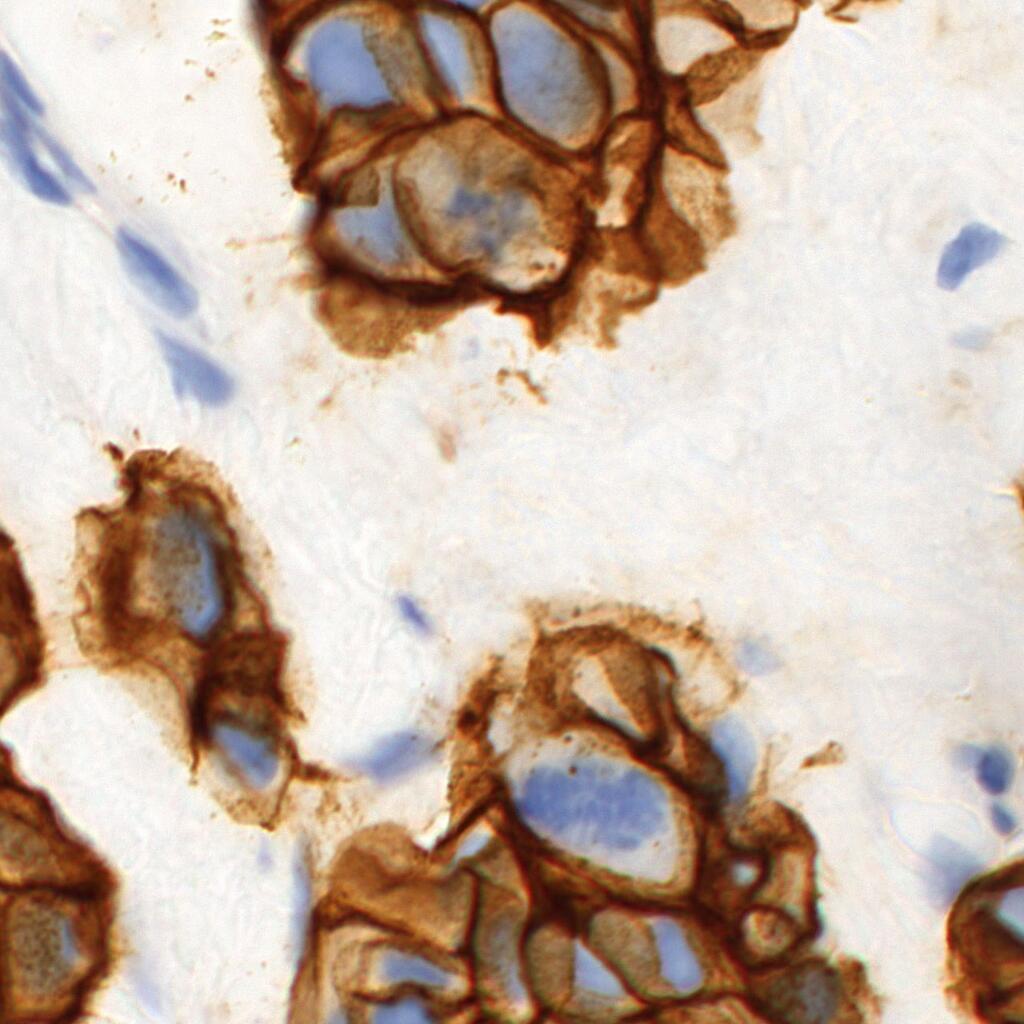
Breast cancer tissue stained for HER2.
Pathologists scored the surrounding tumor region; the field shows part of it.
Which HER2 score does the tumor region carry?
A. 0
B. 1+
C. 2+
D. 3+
D. 3+